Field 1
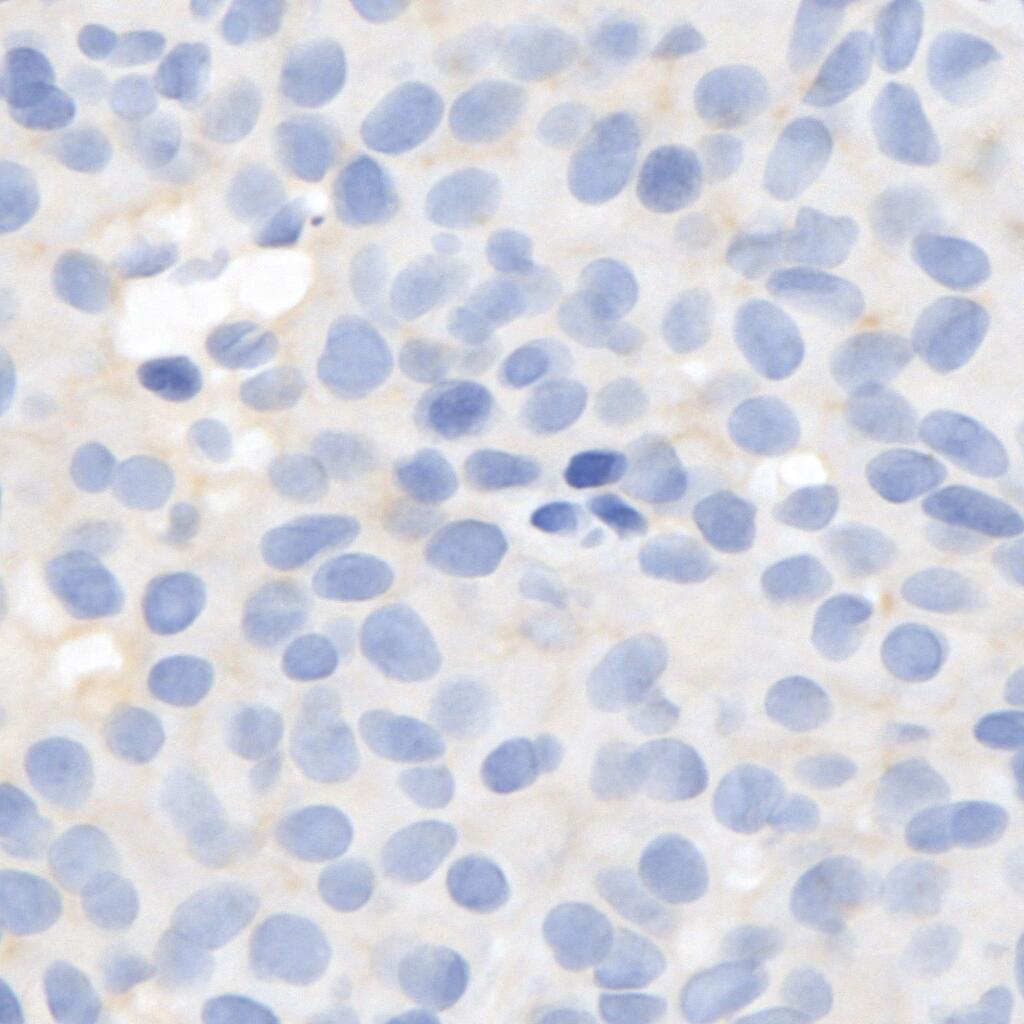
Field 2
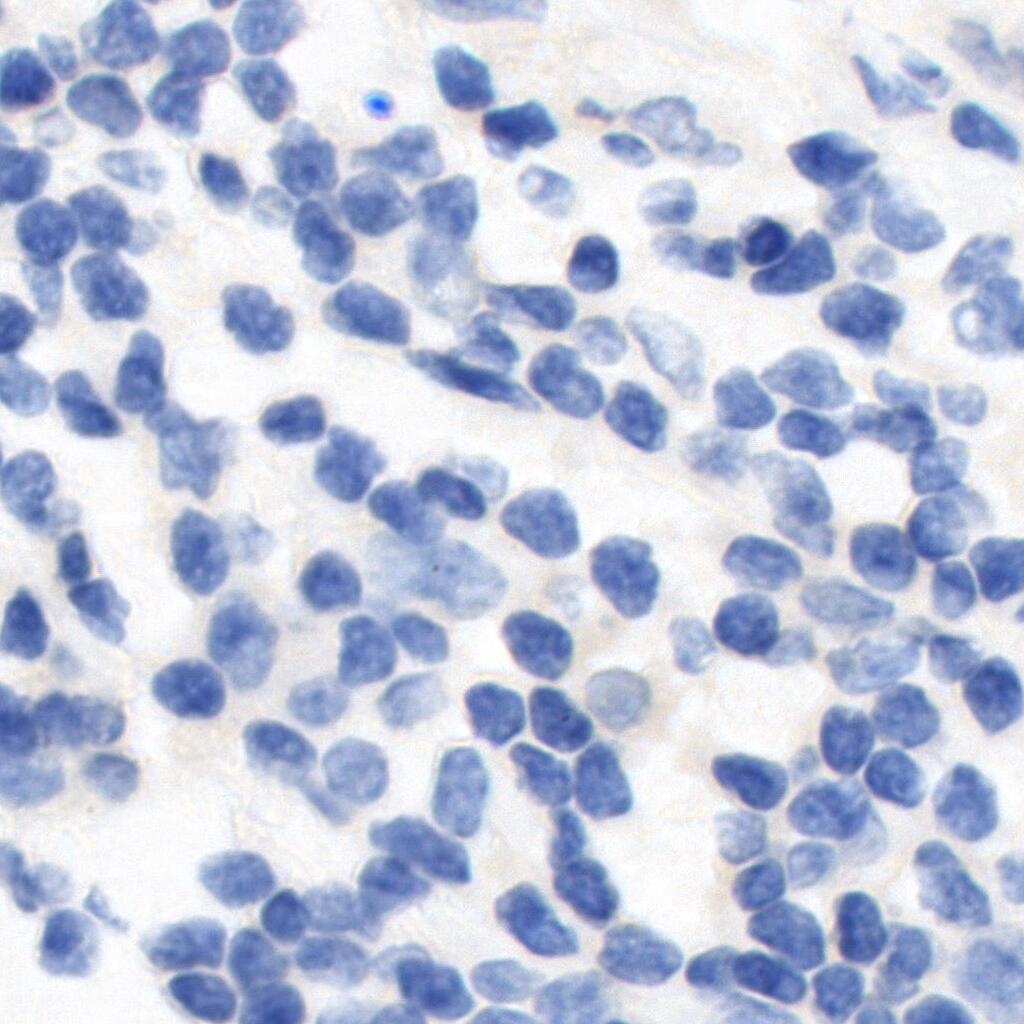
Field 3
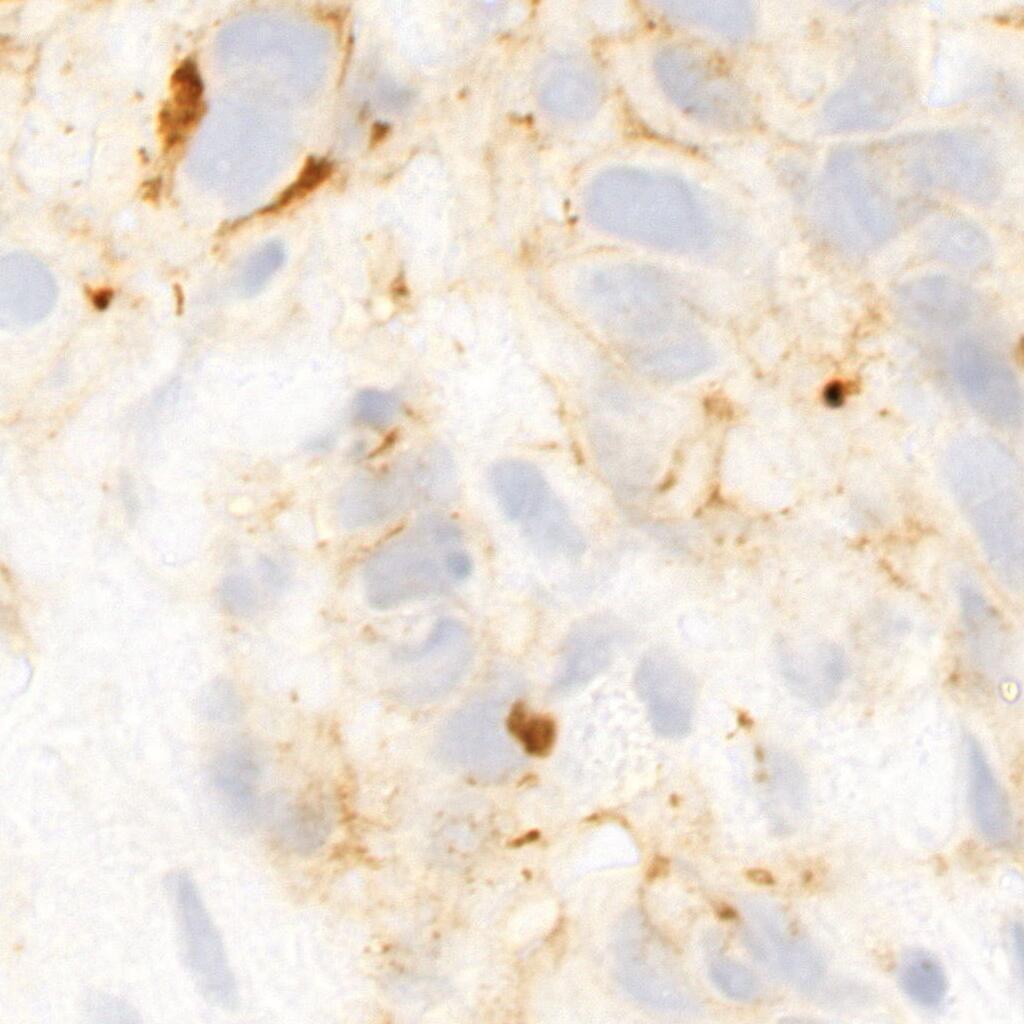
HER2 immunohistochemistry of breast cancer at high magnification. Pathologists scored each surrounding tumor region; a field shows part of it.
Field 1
IHC score of the tumor region: 0
Interpretation: negative
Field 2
Region's HER2 IHC score: 0
Interpretation: negative
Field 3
HER2 score of the region: 1+
Interpretation: negative